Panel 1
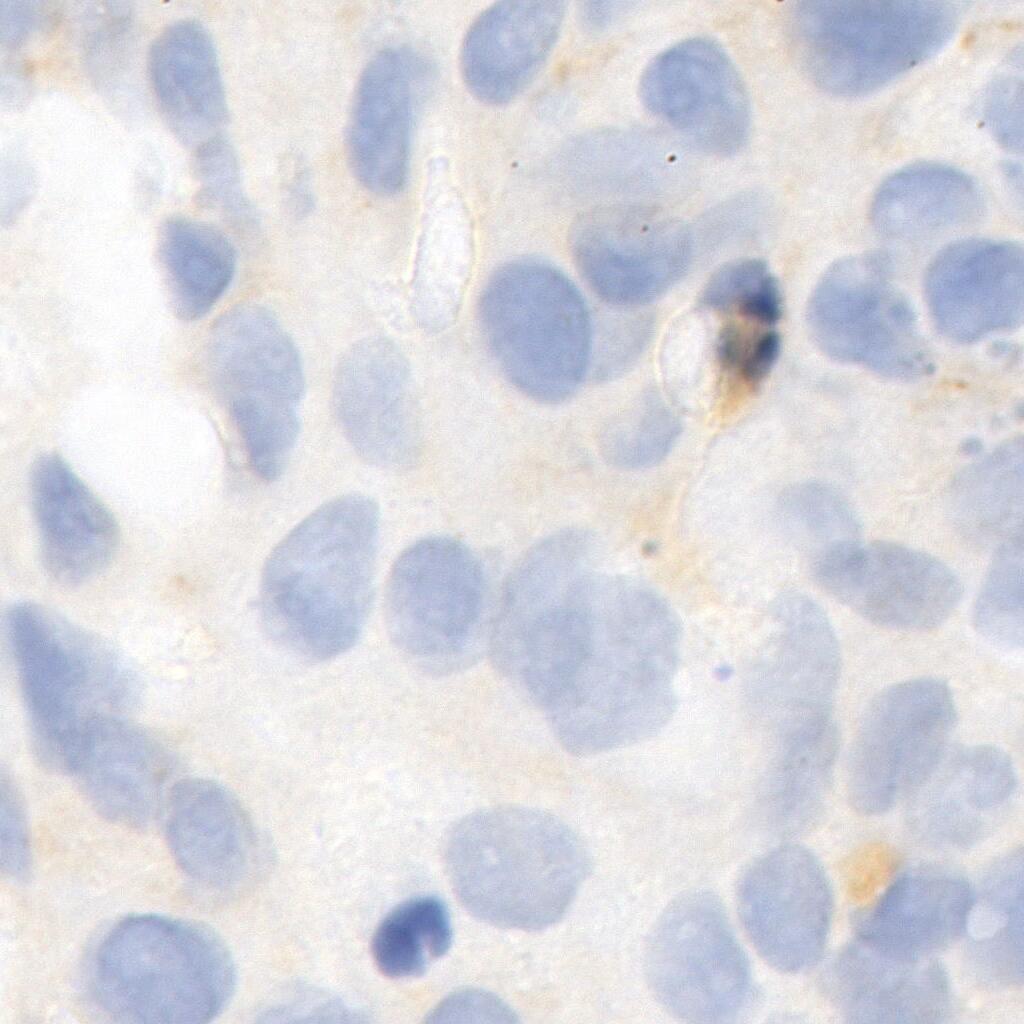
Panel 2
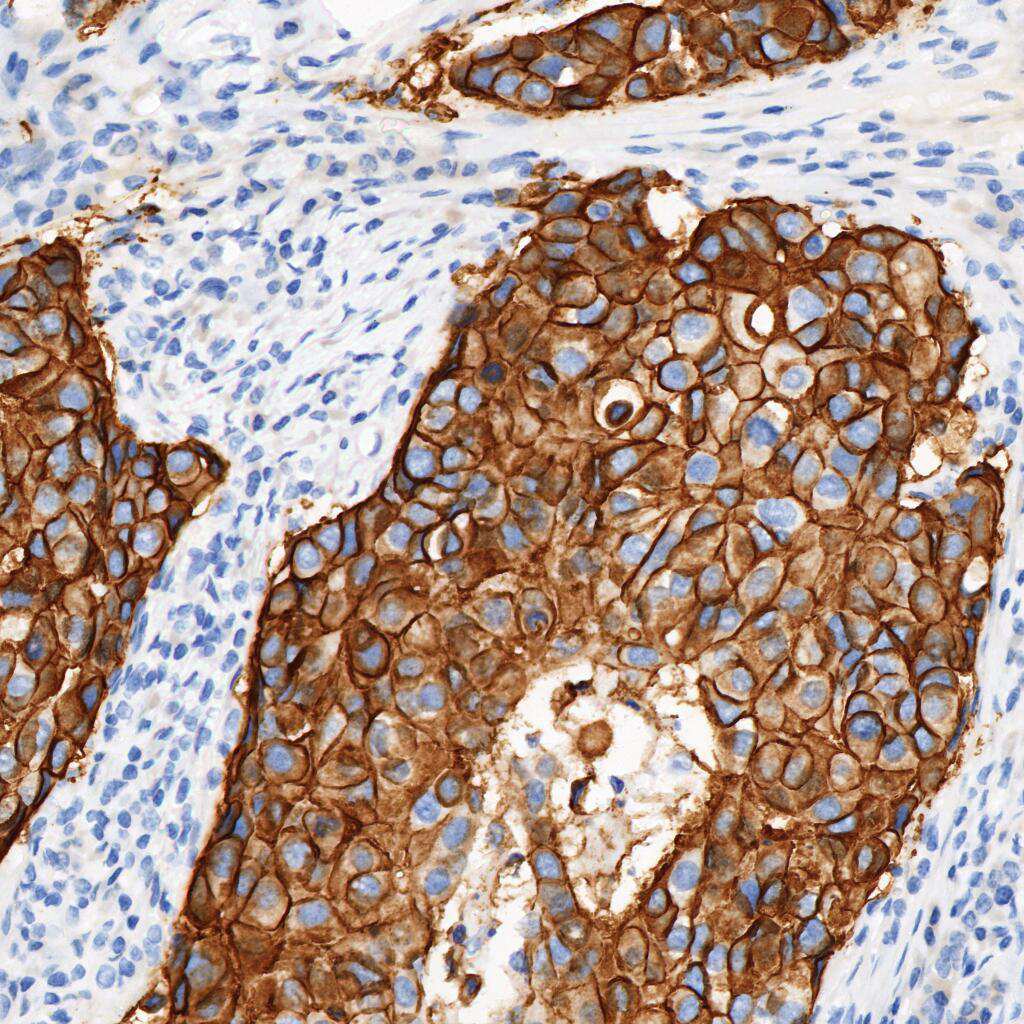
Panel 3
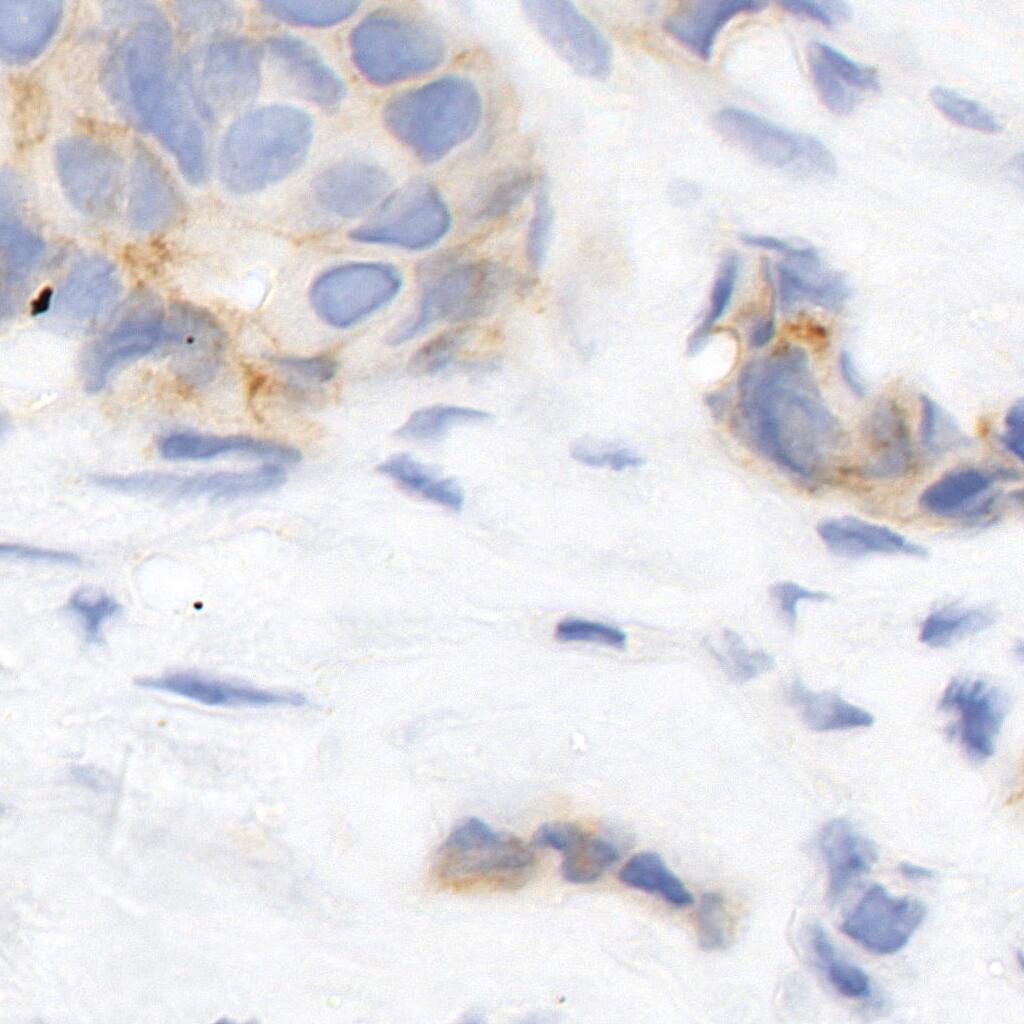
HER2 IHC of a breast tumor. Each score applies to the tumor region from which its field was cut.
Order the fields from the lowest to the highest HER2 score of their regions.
Panel 1 (0), Panel 3 (1+), Panel 2 (3+).
Panel 1: negative.
Panel 2: positive.
Panel 3: negative.